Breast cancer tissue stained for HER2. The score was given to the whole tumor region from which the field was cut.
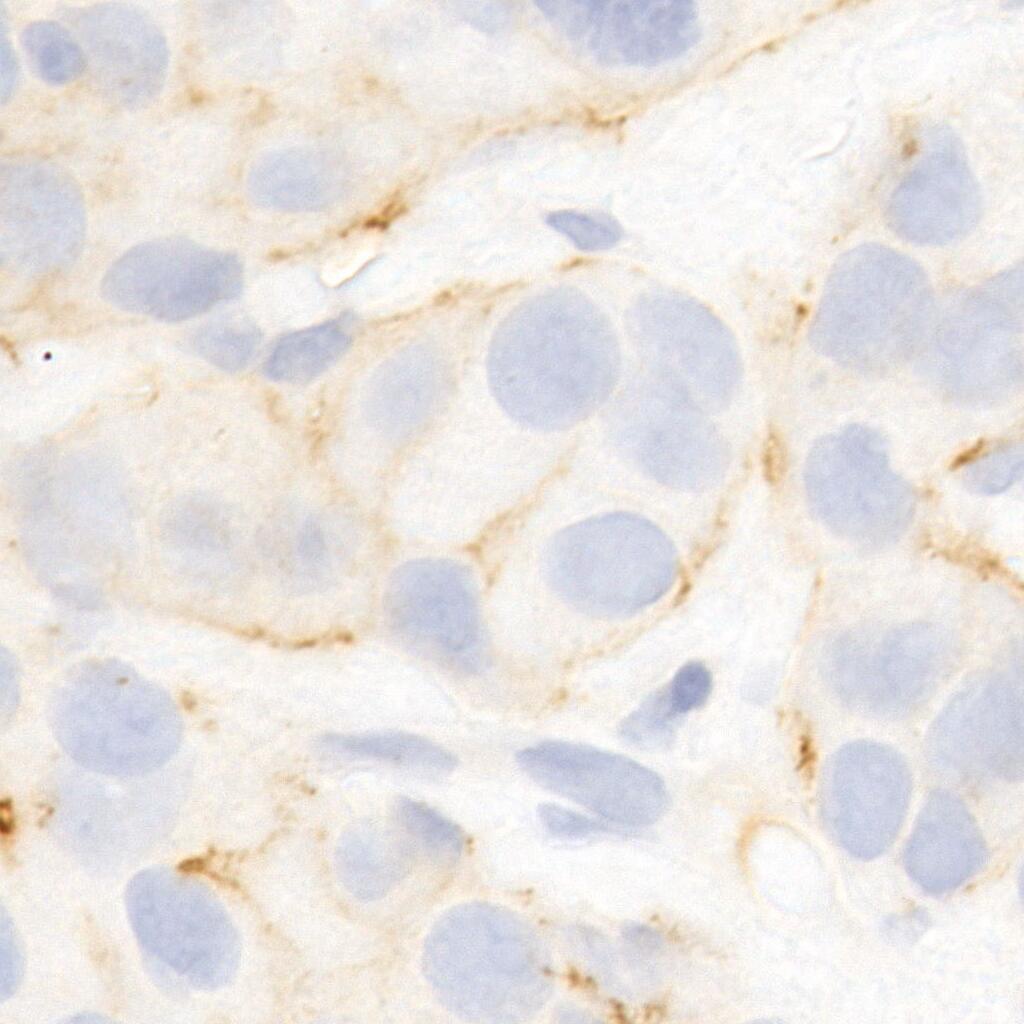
HER2 score of the region: 1+
Interpretation: negative